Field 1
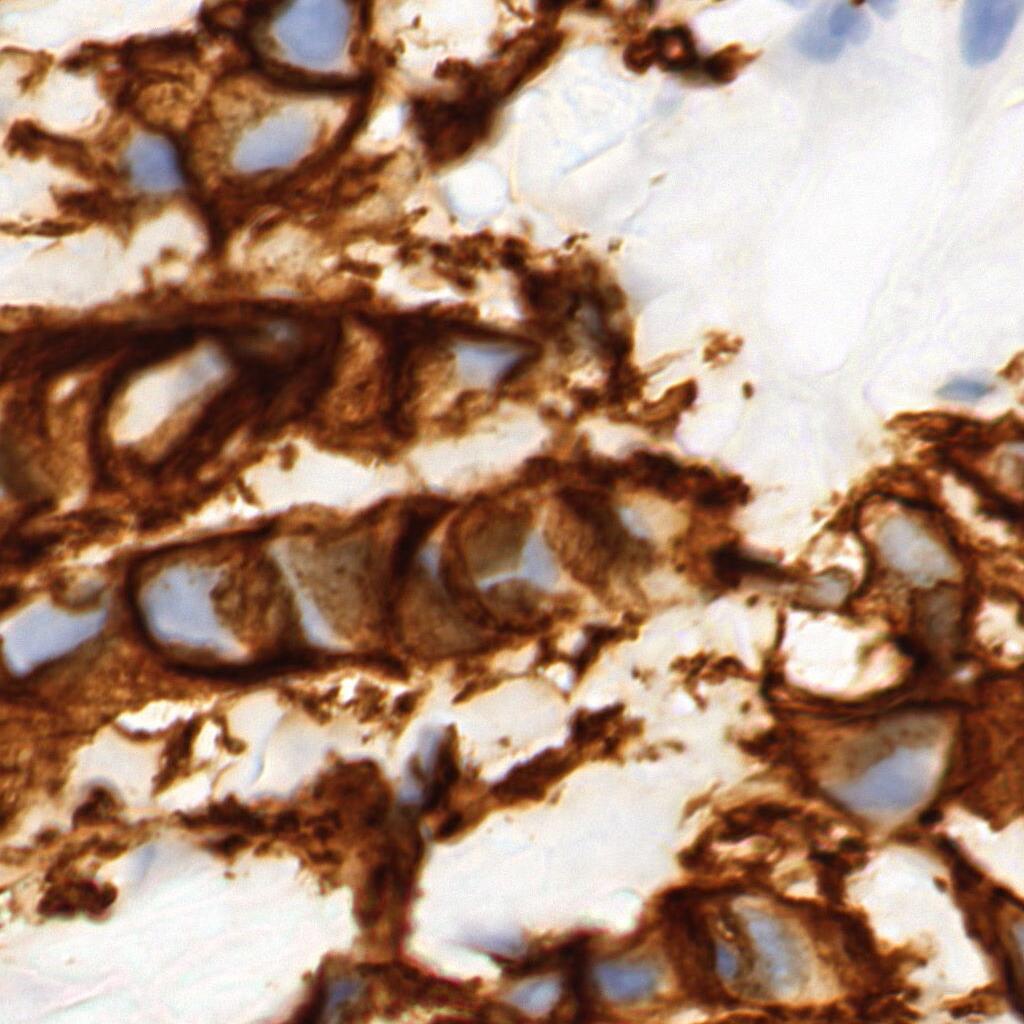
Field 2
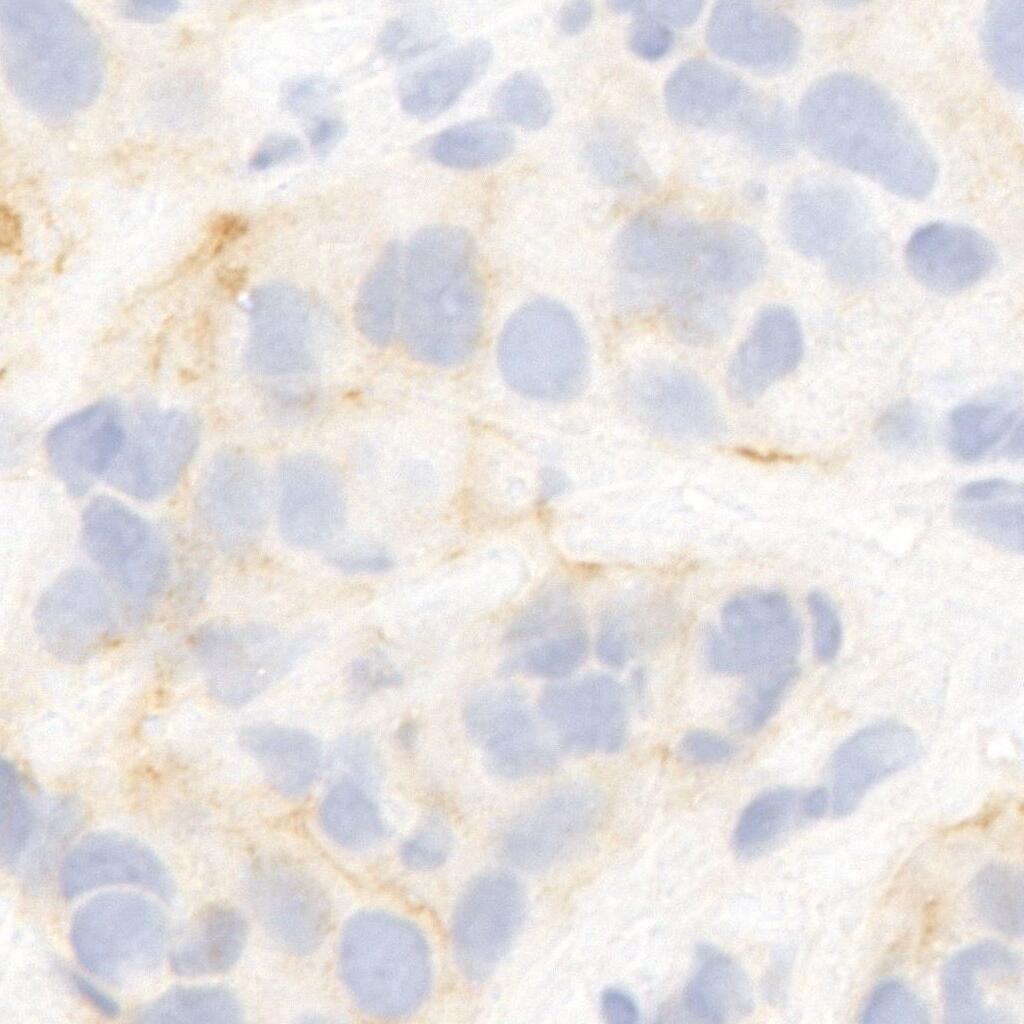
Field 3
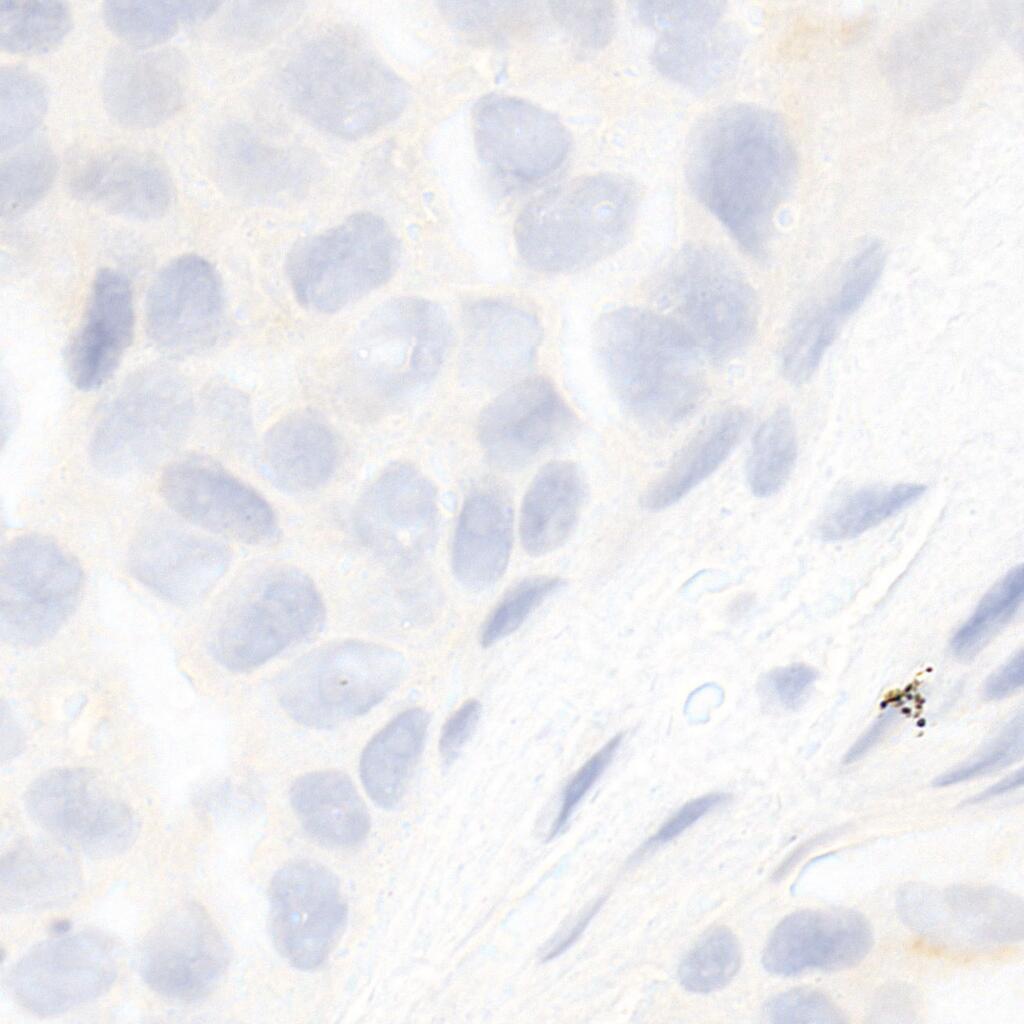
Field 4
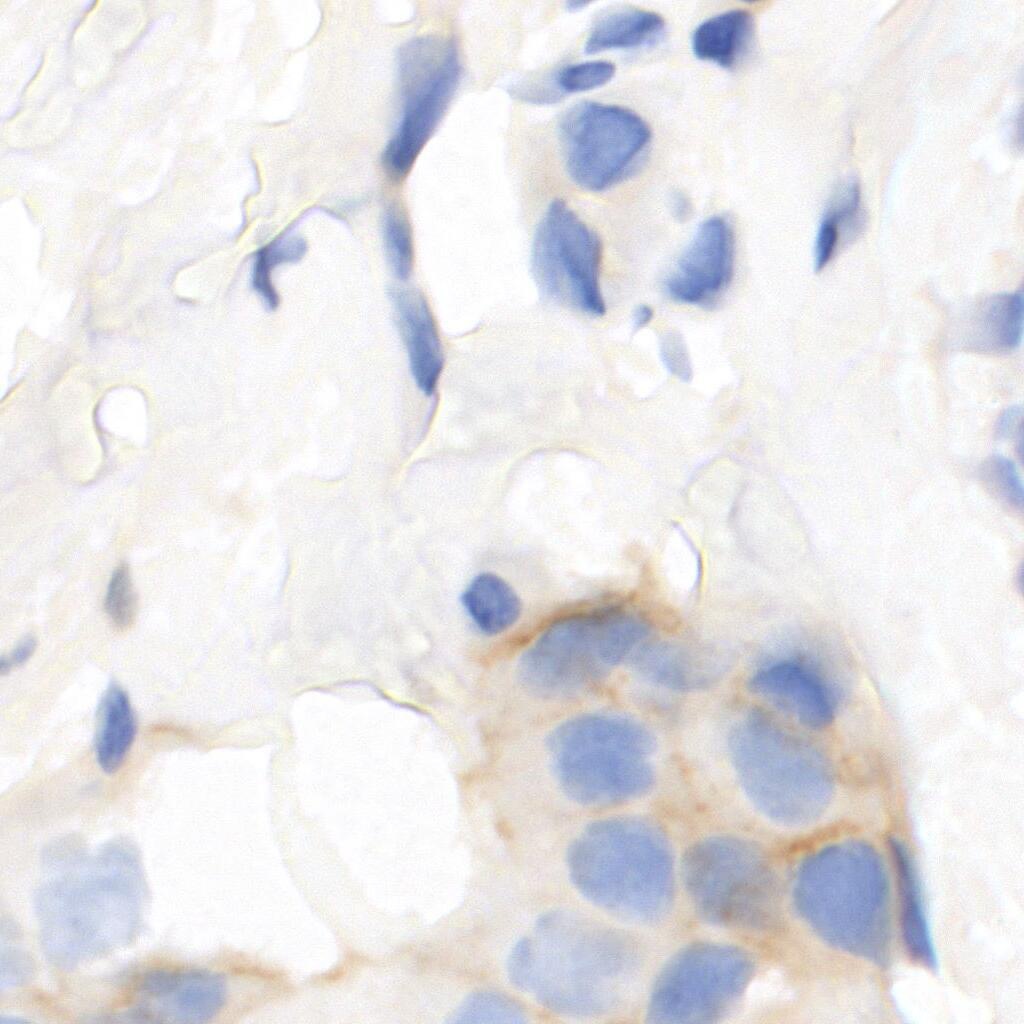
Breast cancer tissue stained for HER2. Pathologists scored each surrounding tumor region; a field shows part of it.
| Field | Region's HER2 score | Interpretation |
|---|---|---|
| 1 | 3+ | positive |
| 2 | 1+ | negative |
| 3 | 0 | negative |
| 4 | 1+ | negative |